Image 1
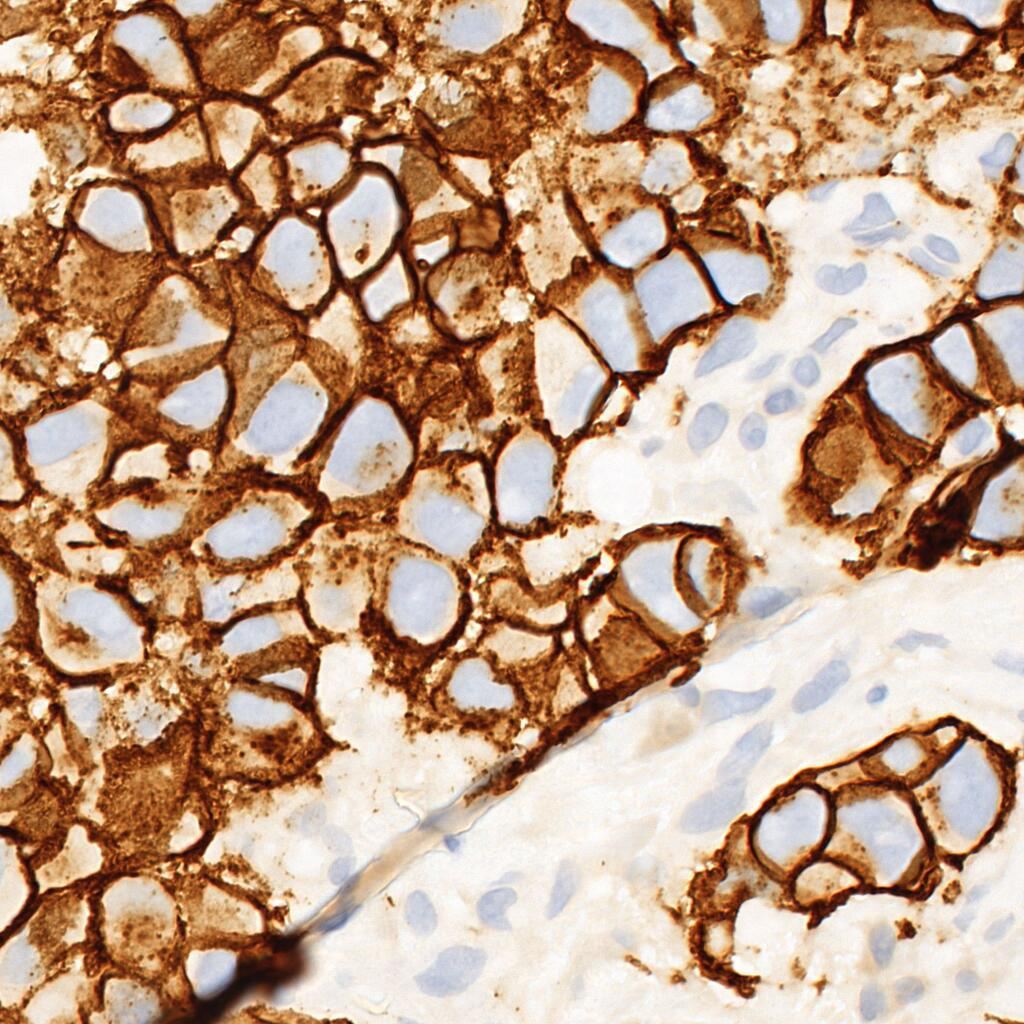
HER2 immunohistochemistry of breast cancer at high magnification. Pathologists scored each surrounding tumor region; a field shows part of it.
IHC score of the tumor region: 3+
Interpretation: positive
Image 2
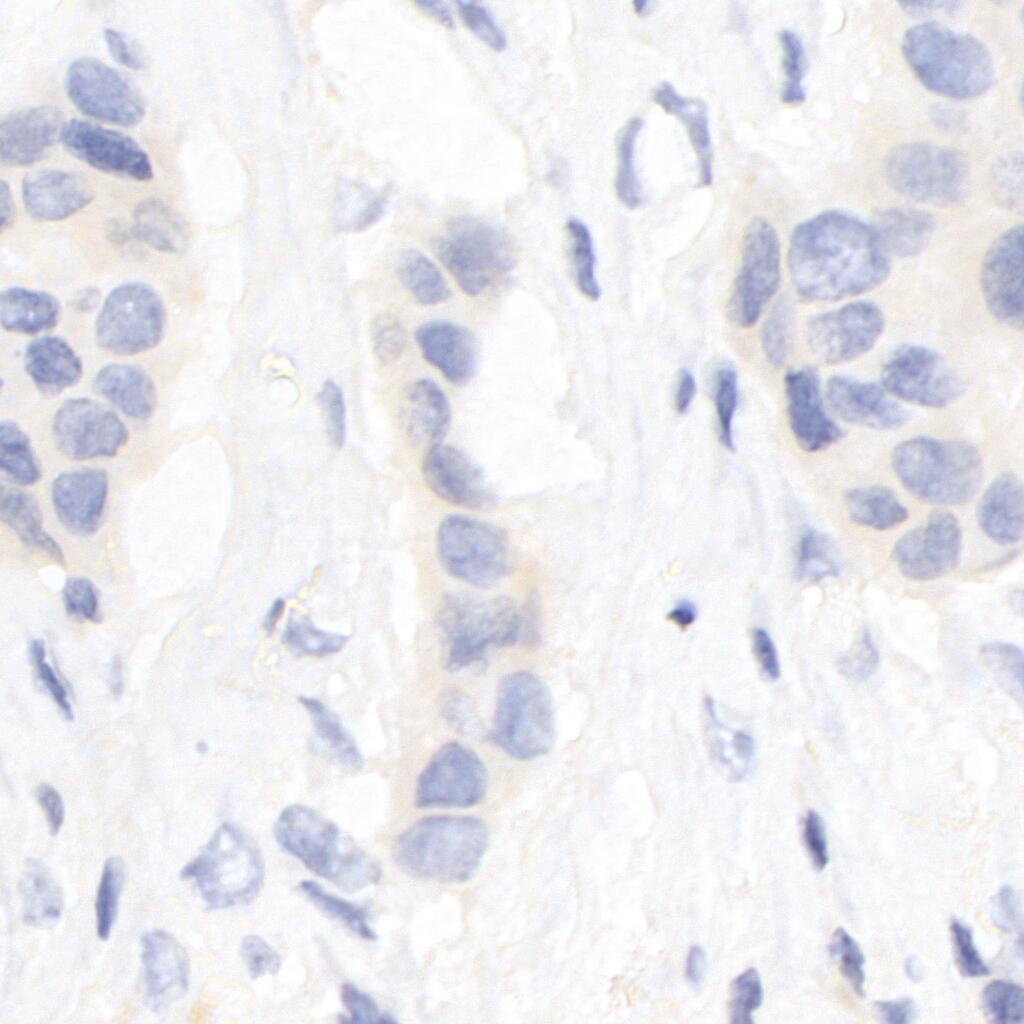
HER2 score of the region: 0
Interpretation: negative
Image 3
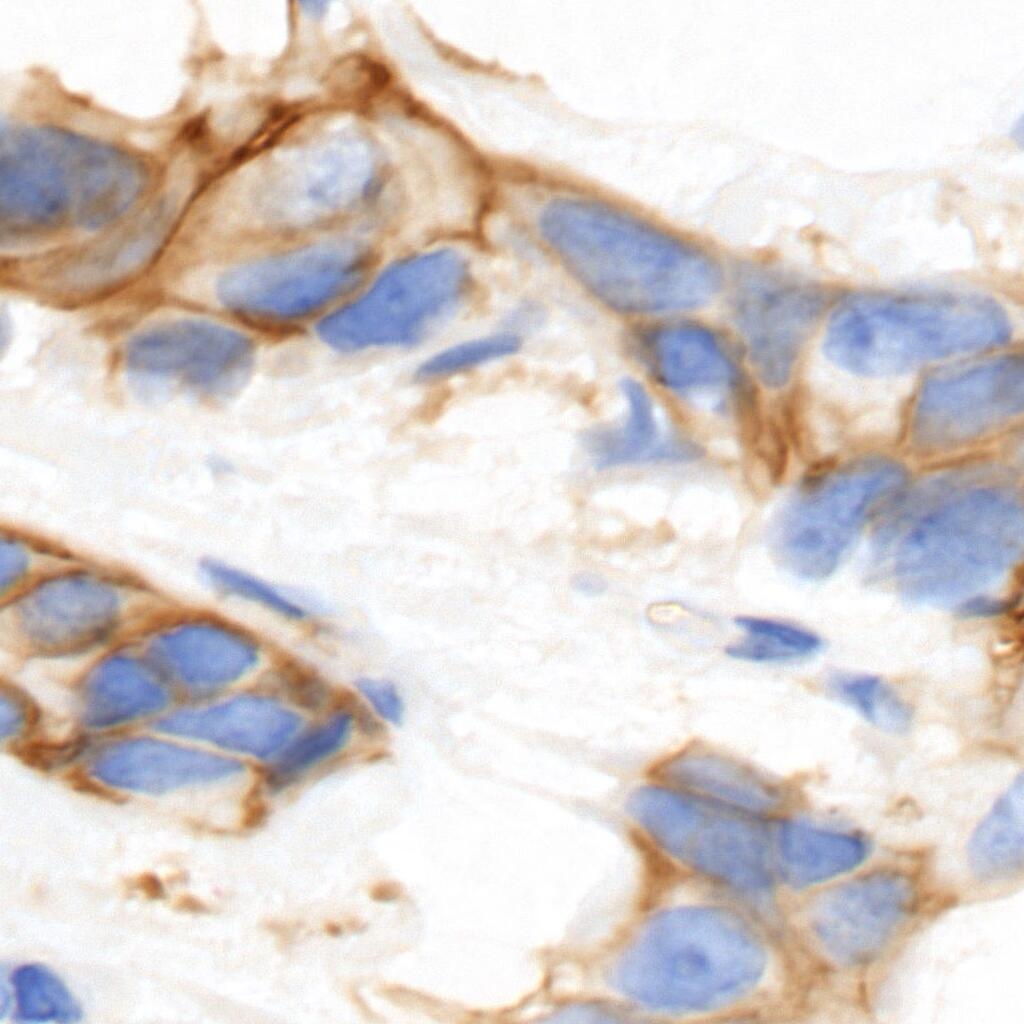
Region's HER2 IHC score: 2+
Interpretation: equivocal